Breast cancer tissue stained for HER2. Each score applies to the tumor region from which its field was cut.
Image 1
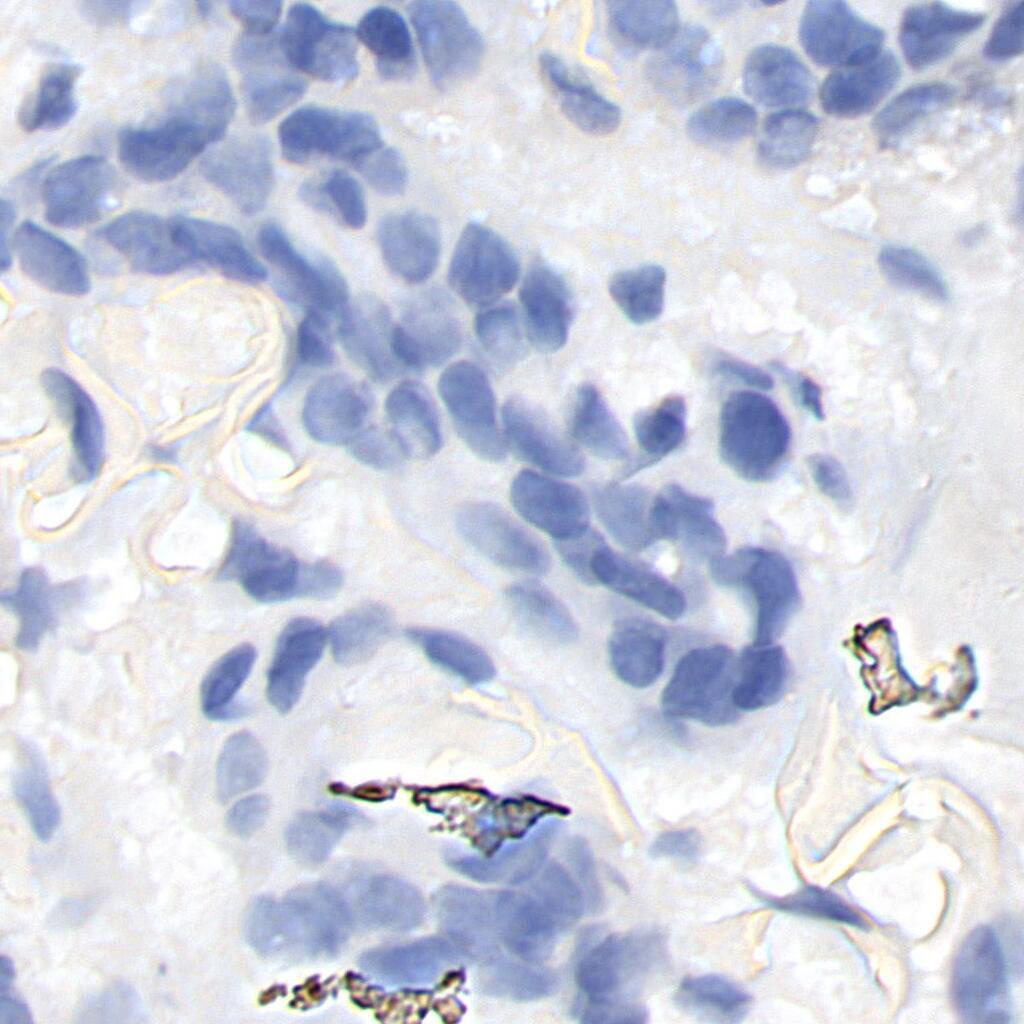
HER2 score of the region: 0, negative. One field does not decide a patient's score, which is read over all tumor cells in the specimen.
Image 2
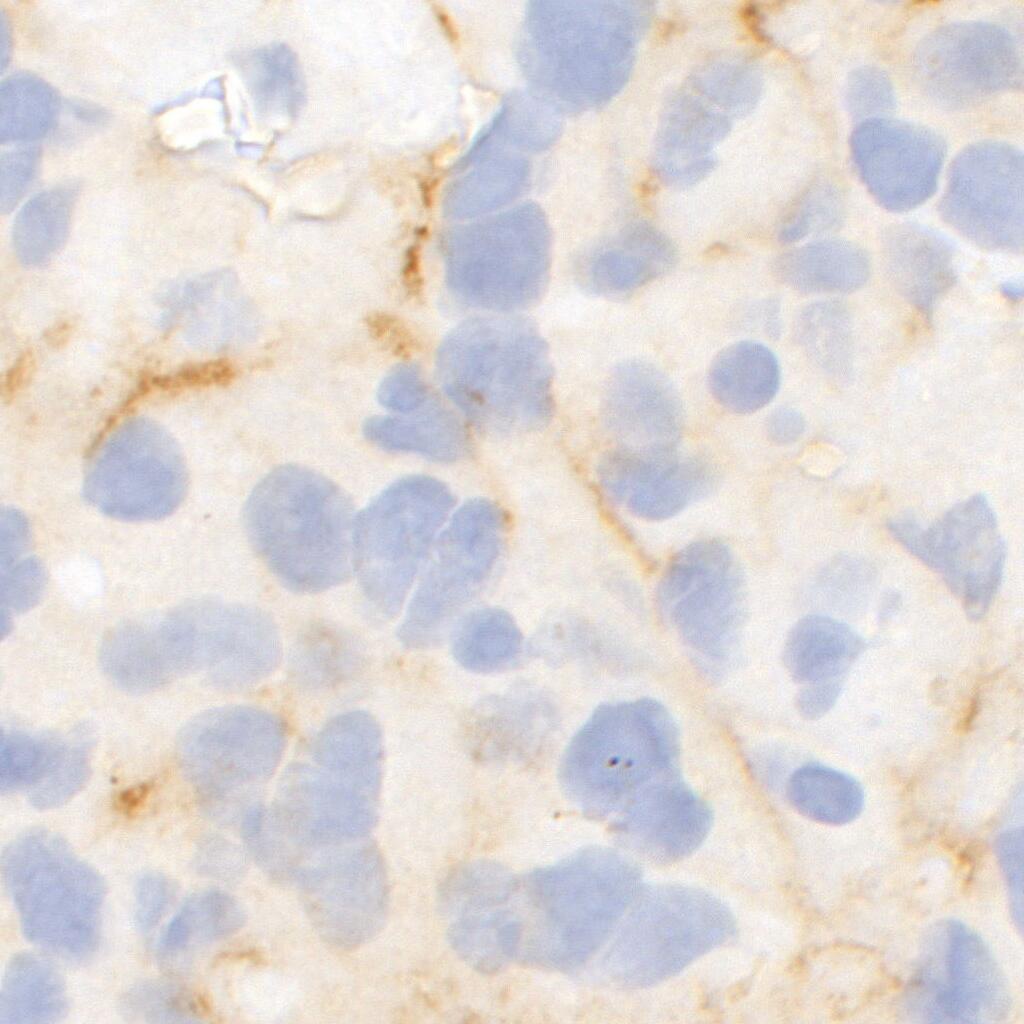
Region's HER2 IHC score: 1+, negative. This score means faint or weak, incomplete membrane staining.
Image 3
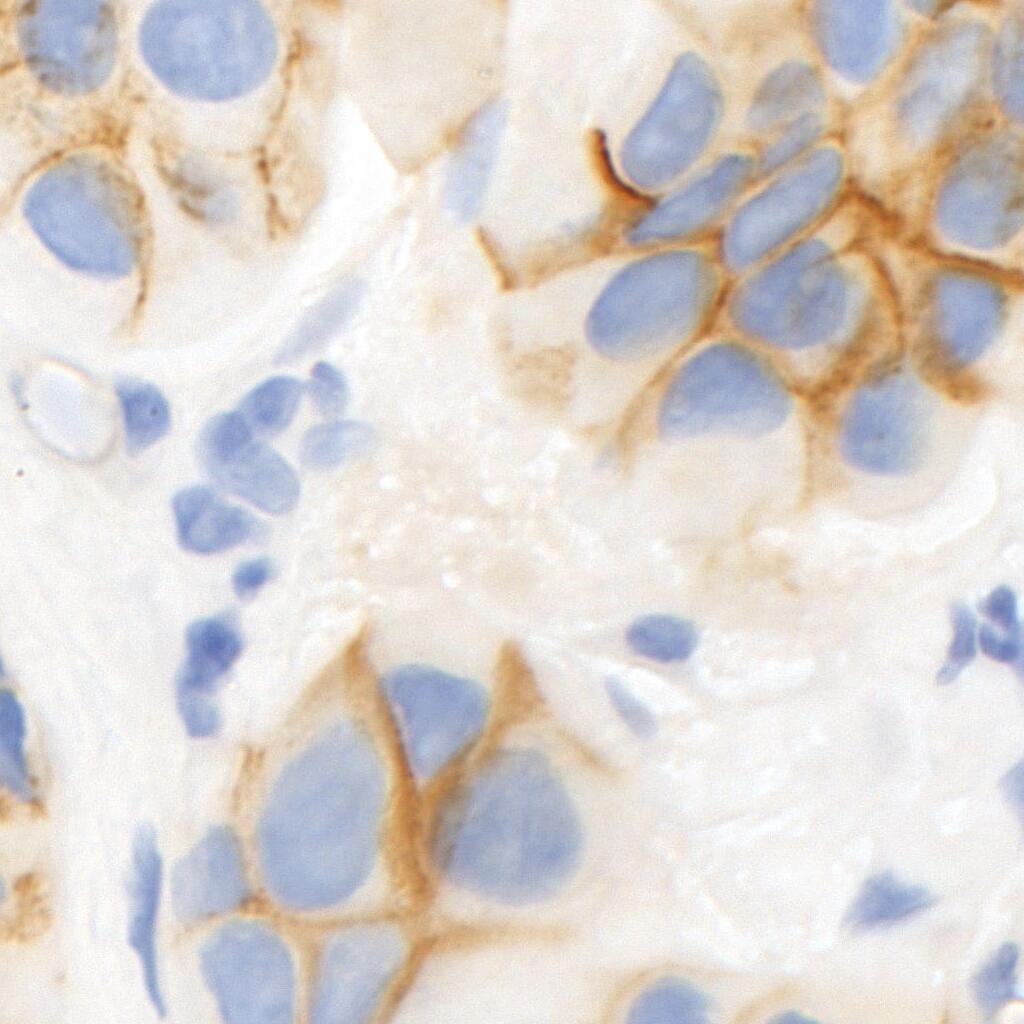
The region scores 2+, a score defined as weak to moderate circumferential membrane staining in over 10% of tumor cells. The result is equivocal.
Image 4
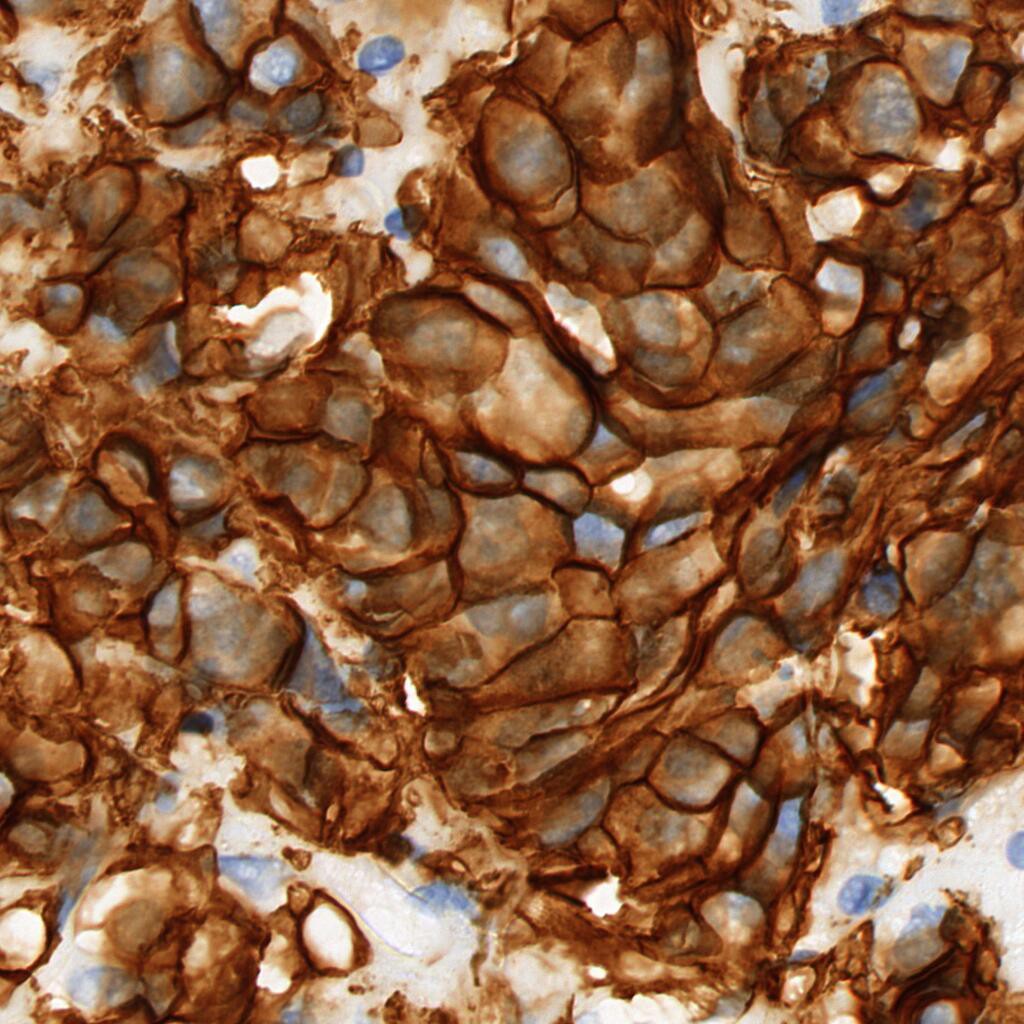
The region is positive for HER2 by immunohistochemistry (score 3+).